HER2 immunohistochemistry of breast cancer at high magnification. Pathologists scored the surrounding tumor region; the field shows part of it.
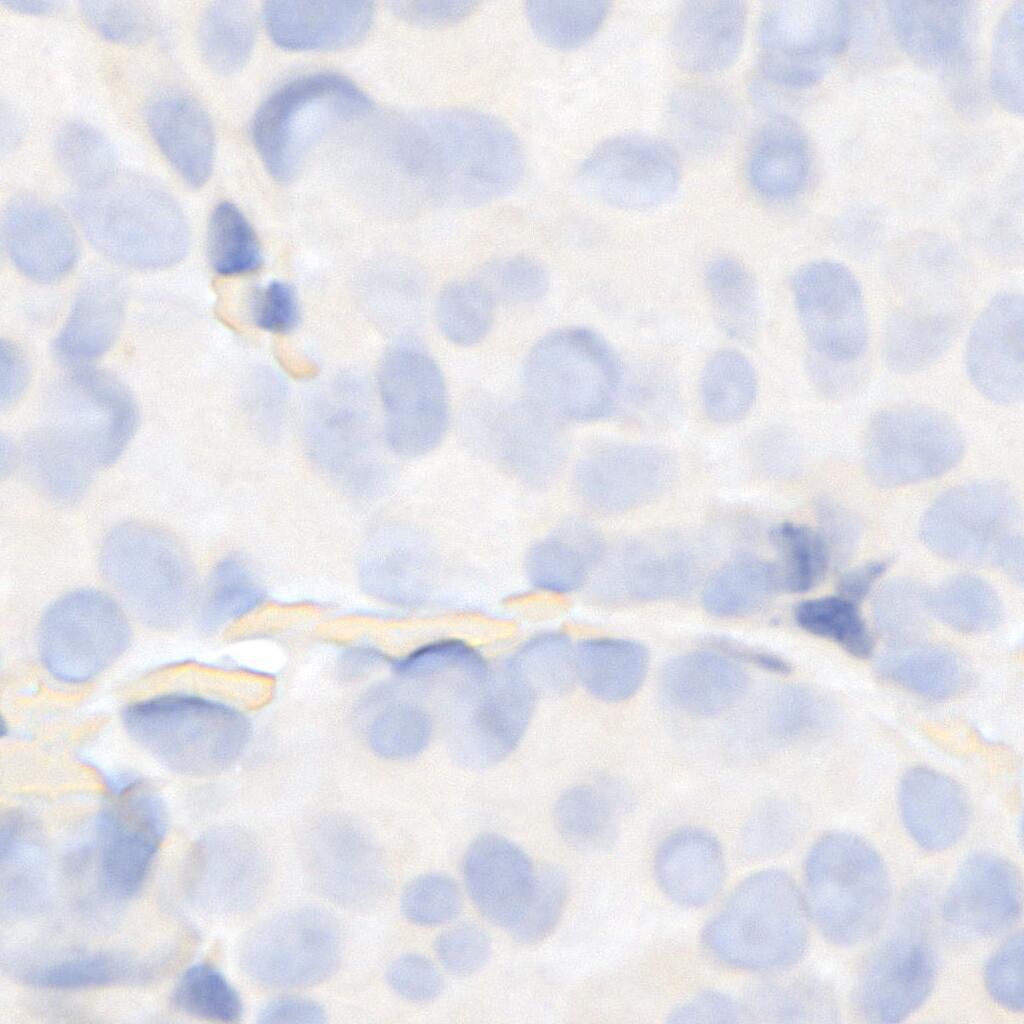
The region scores 0, which is negative.